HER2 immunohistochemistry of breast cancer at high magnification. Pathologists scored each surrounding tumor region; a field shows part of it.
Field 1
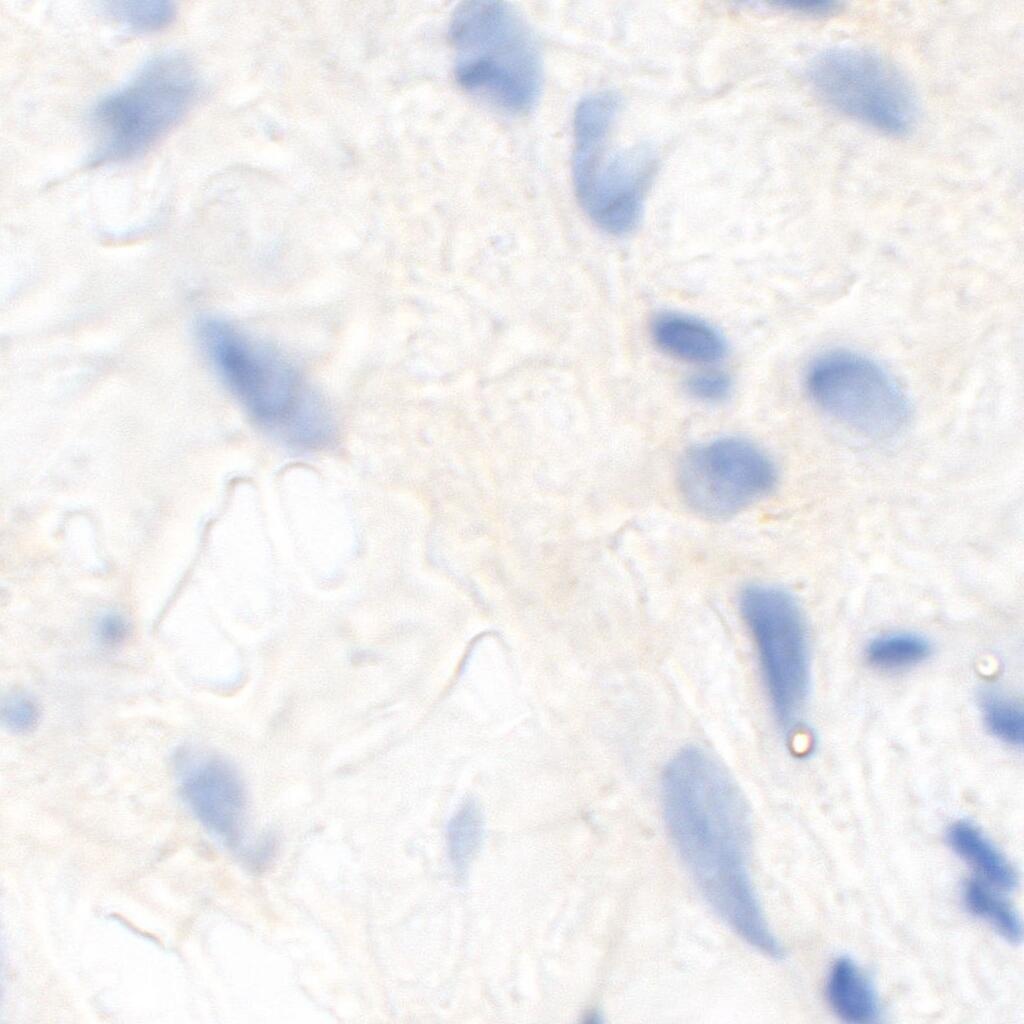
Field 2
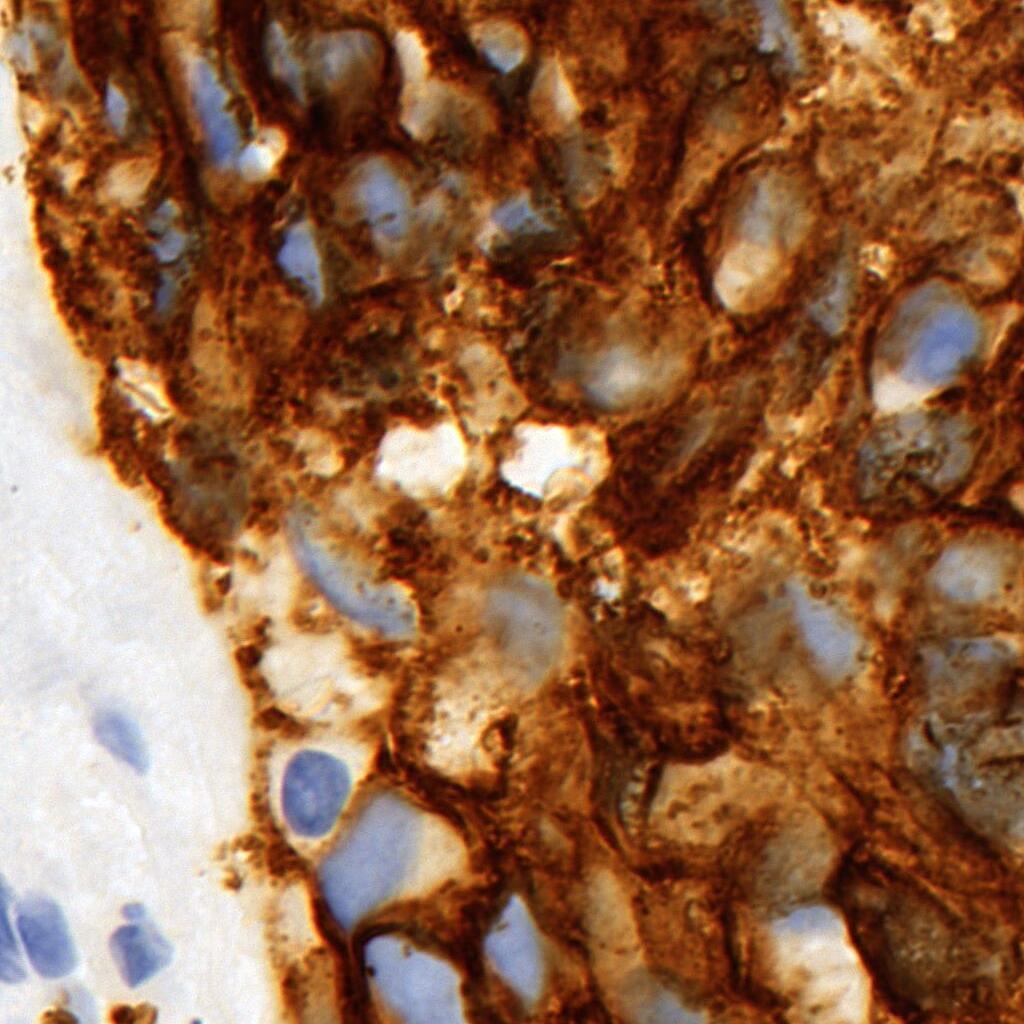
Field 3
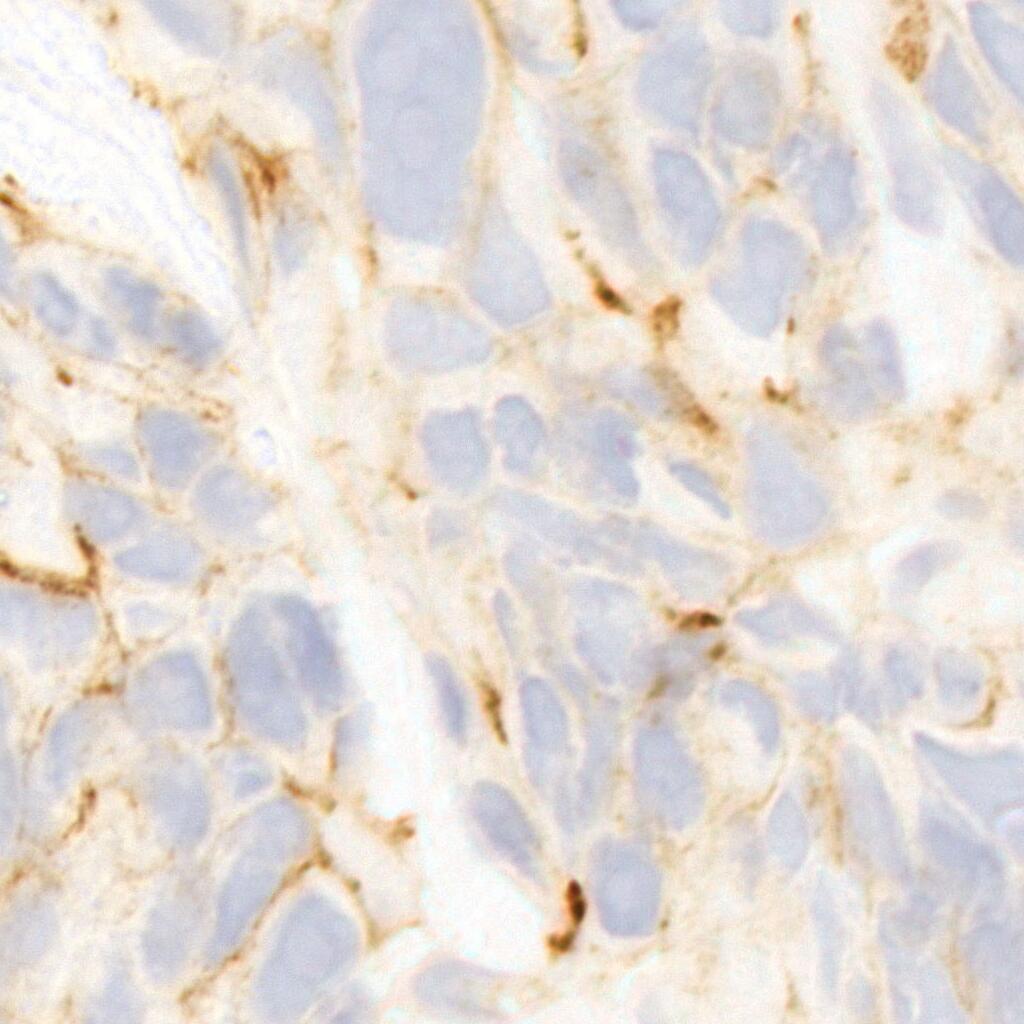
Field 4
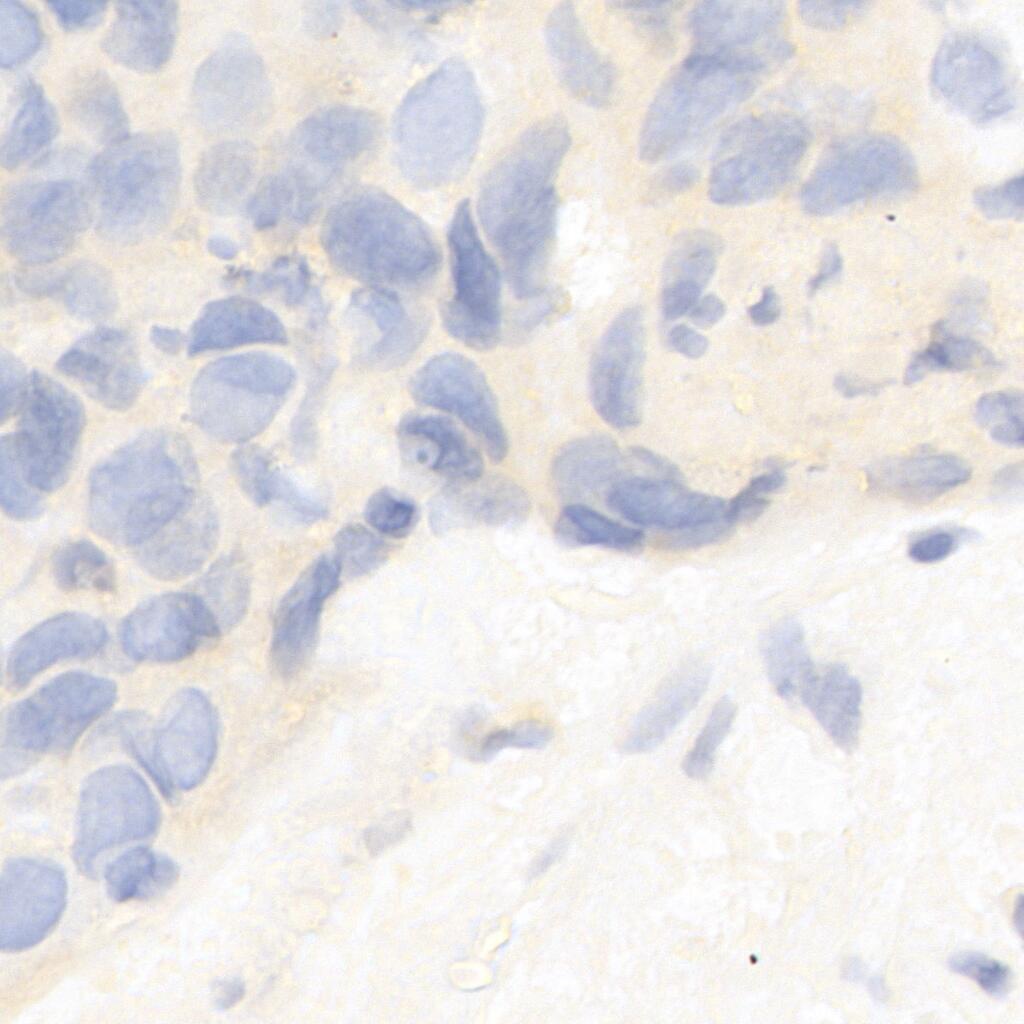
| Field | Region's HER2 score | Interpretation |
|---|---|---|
| 1 | 0 | negative |
| 2 | 3+ | positive |
| 3 | 1+ | negative |
| 4 | 0 | negative |